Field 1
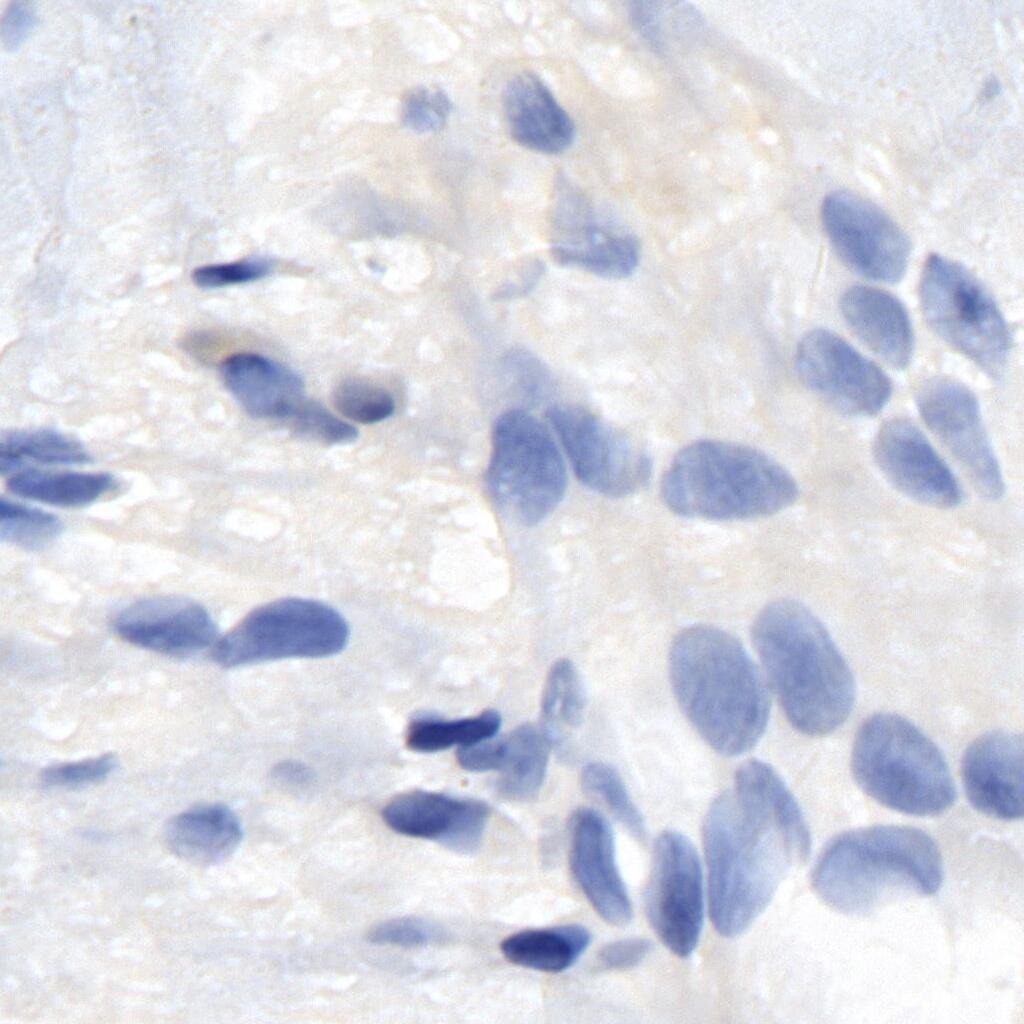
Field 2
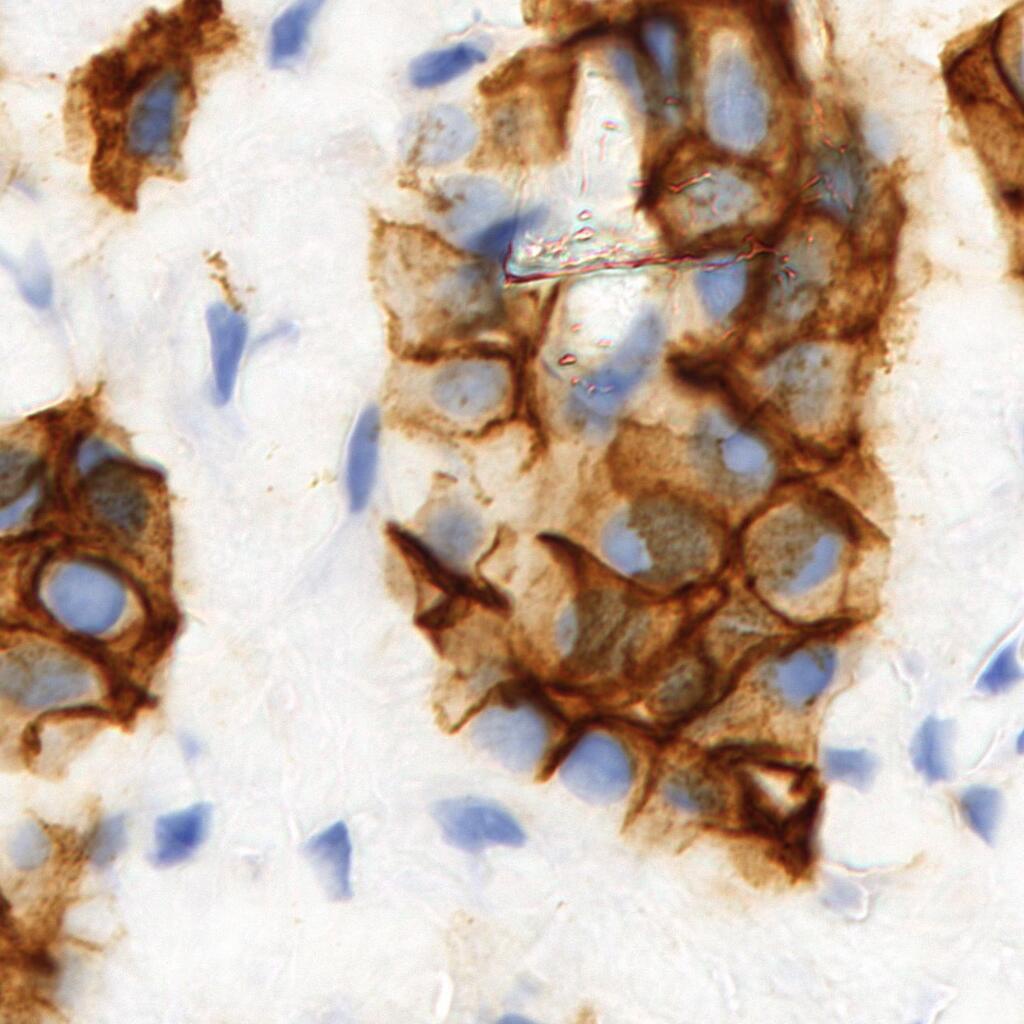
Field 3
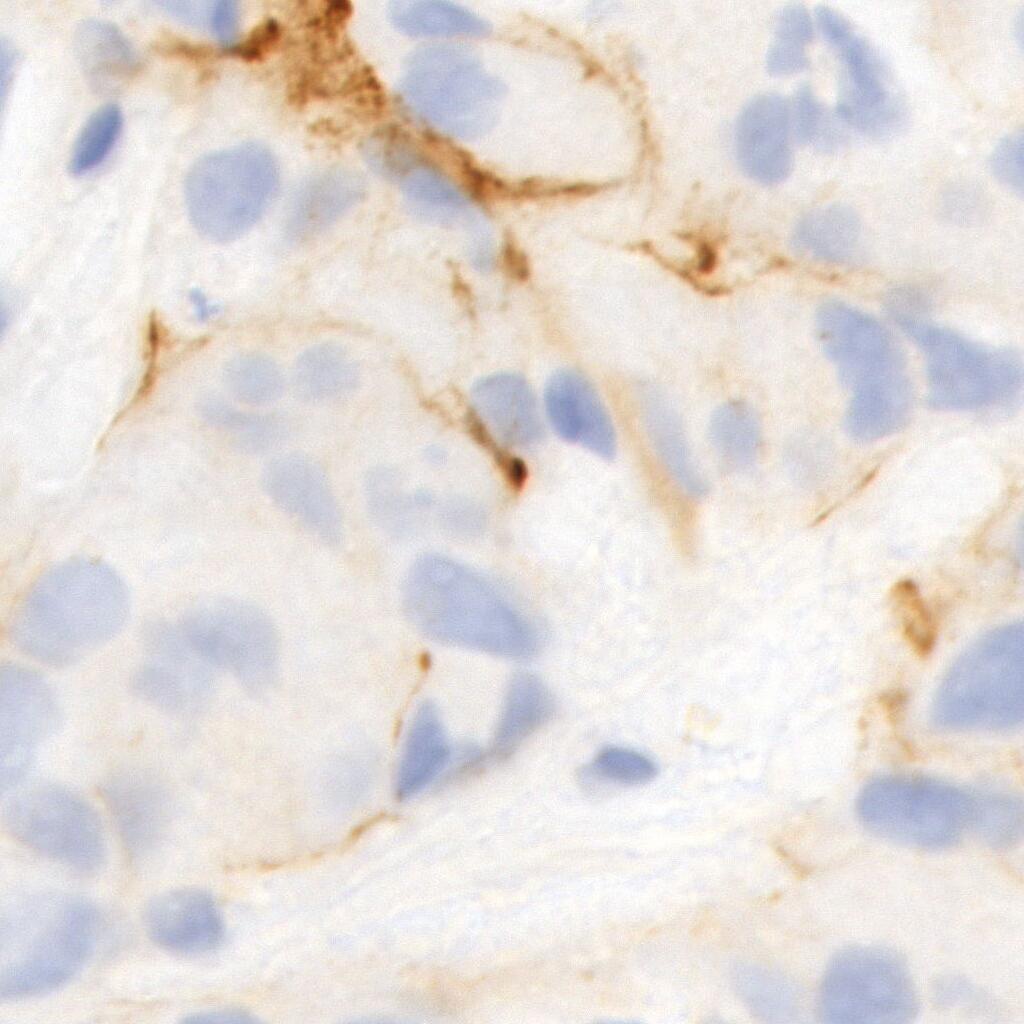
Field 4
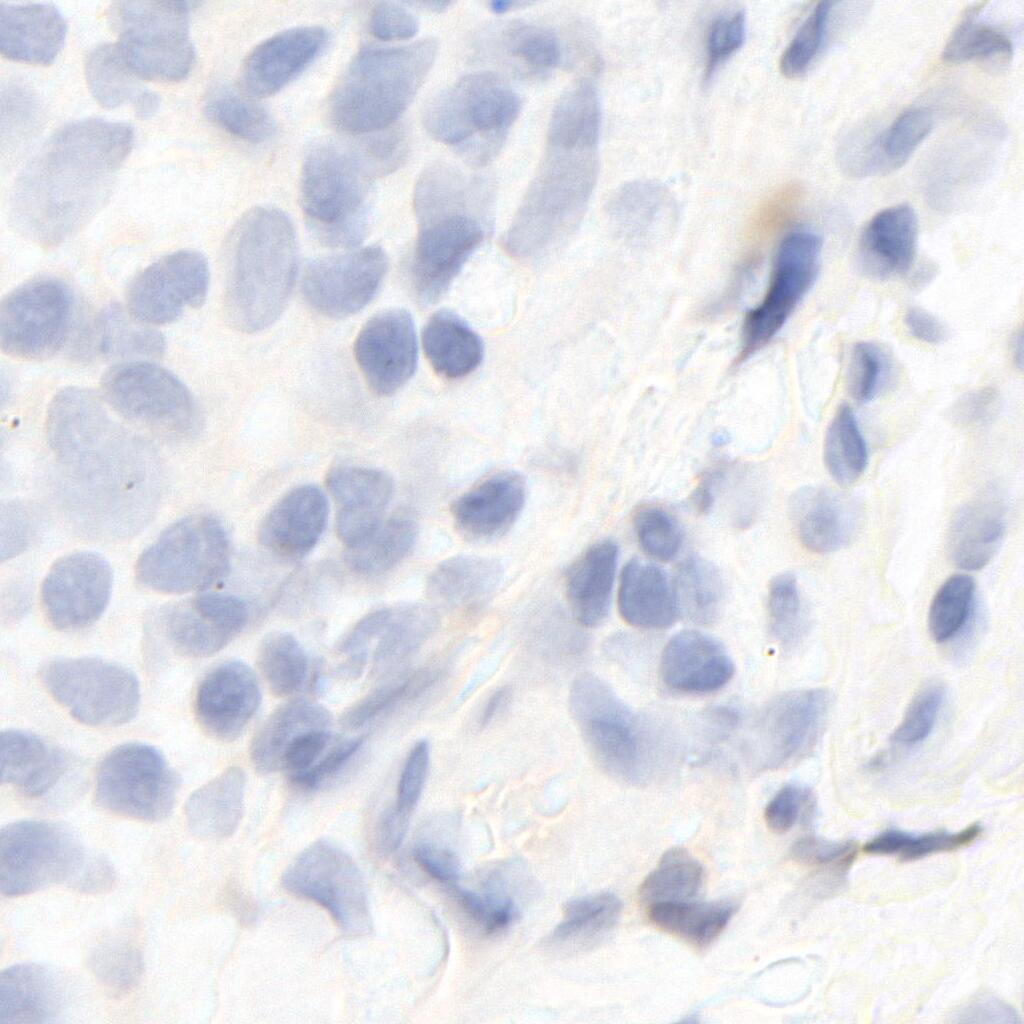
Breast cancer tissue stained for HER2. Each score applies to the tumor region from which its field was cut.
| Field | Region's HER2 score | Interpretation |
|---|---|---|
| 1 | 0 | negative |
| 2 | 3+ | positive |
| 3 | 1+ | negative |
| 4 | 0 | negative |